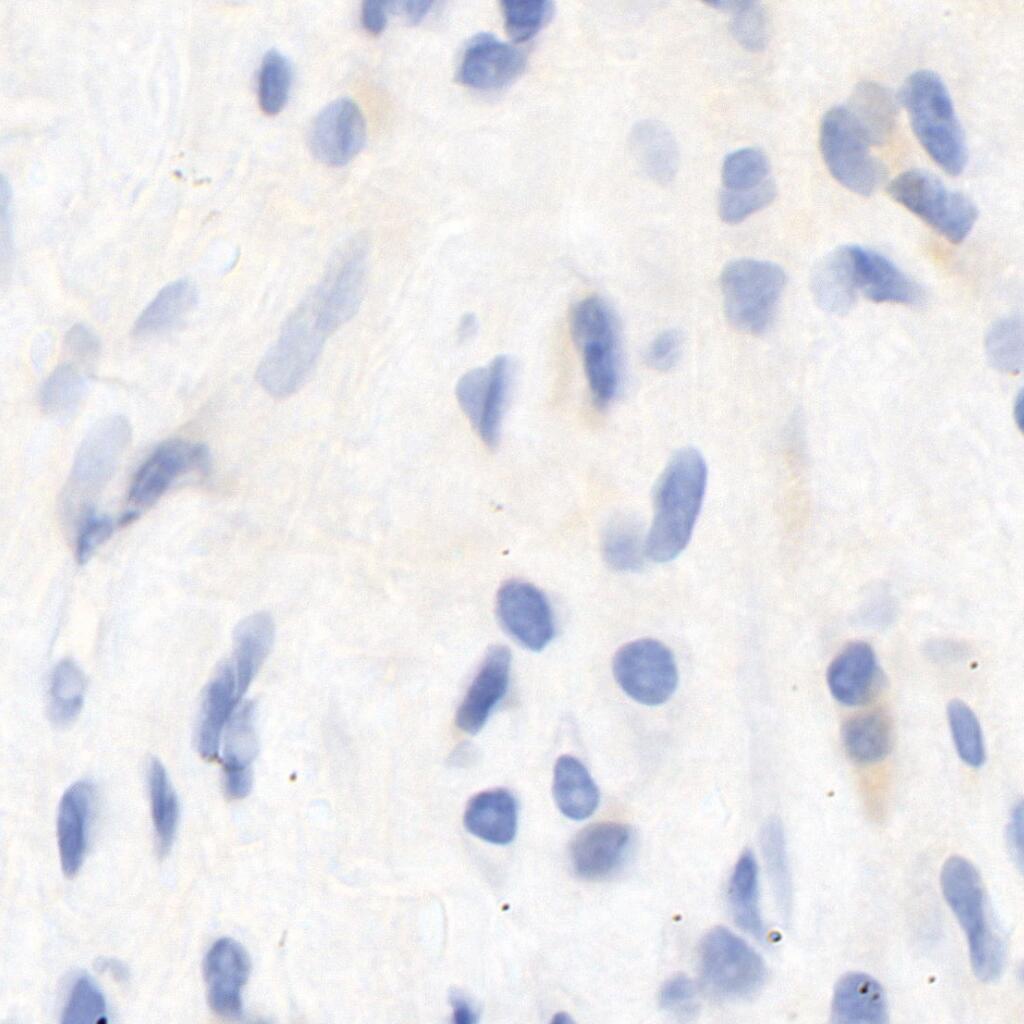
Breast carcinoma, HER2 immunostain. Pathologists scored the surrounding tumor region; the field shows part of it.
The region scores 0, which is negative.